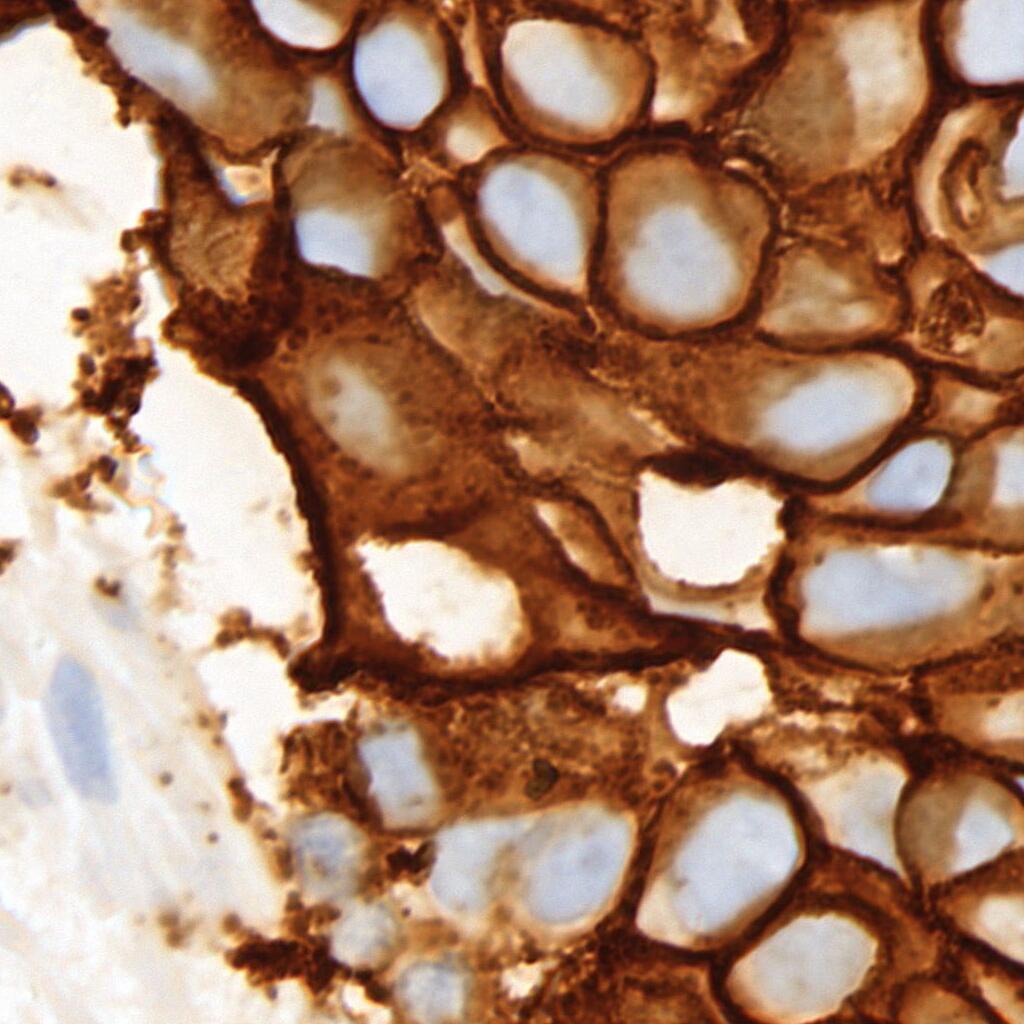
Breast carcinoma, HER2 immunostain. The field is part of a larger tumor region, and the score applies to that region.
HER2 score of the region: 3+
Interpretation: positive